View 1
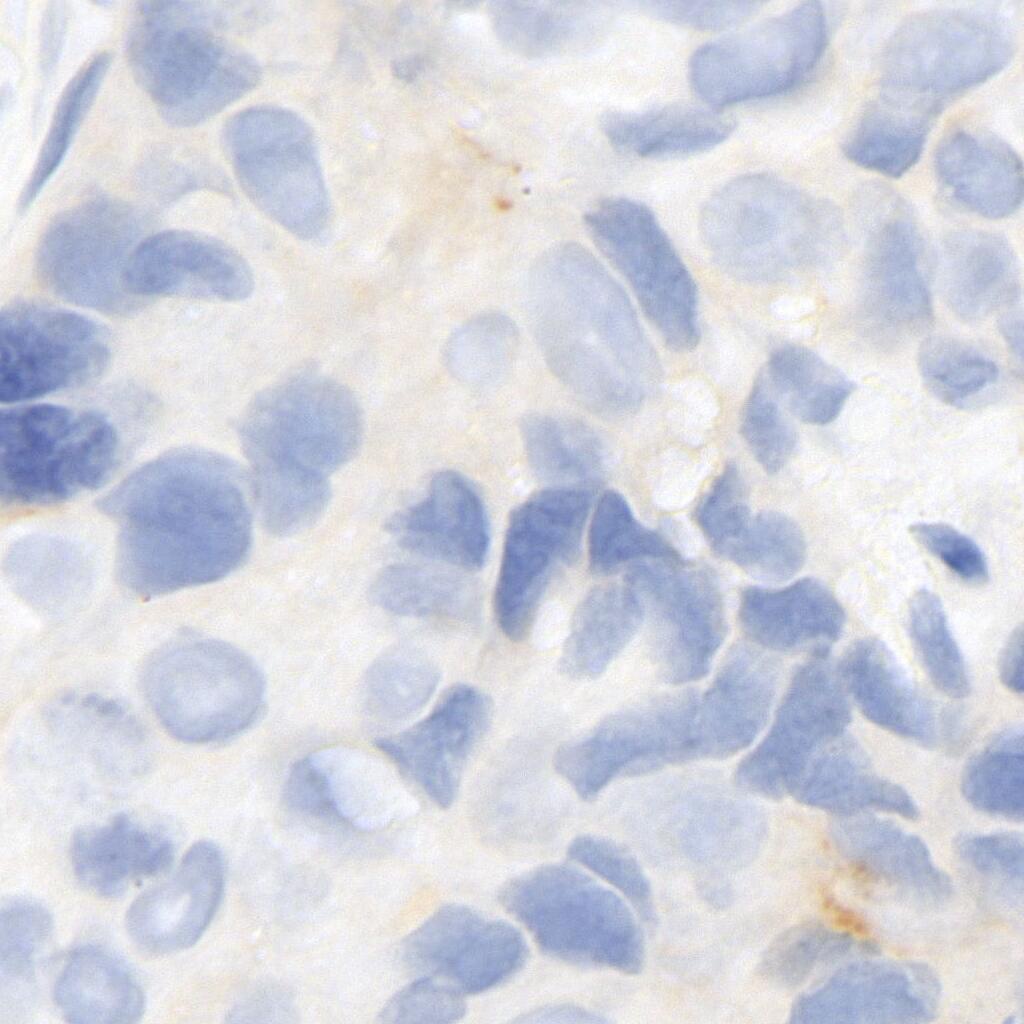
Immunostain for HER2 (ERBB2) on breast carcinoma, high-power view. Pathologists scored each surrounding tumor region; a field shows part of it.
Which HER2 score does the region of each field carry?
The region scores 0, which is negative.
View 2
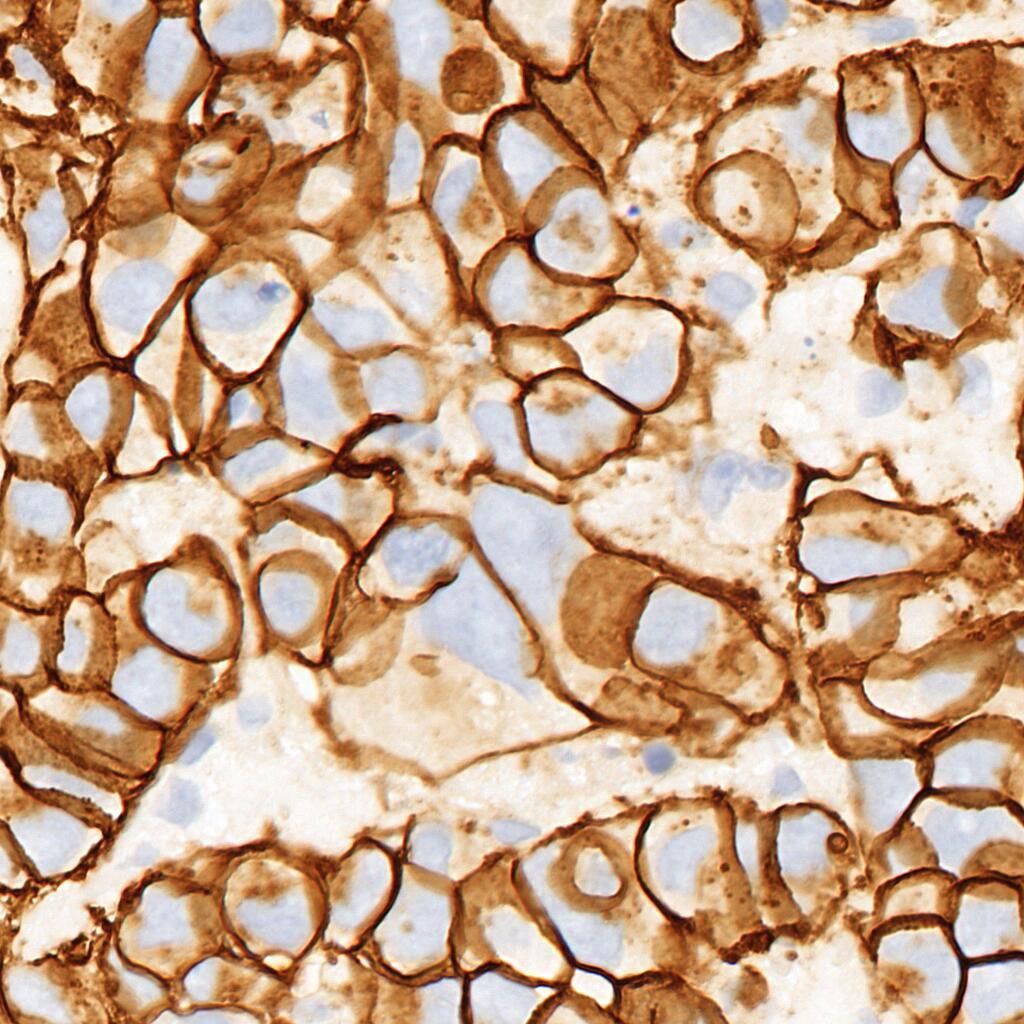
IHC score of the tumor region: 3+, positive. This score means strong, complete circumferential membrane staining in more than 10% of tumor cells.